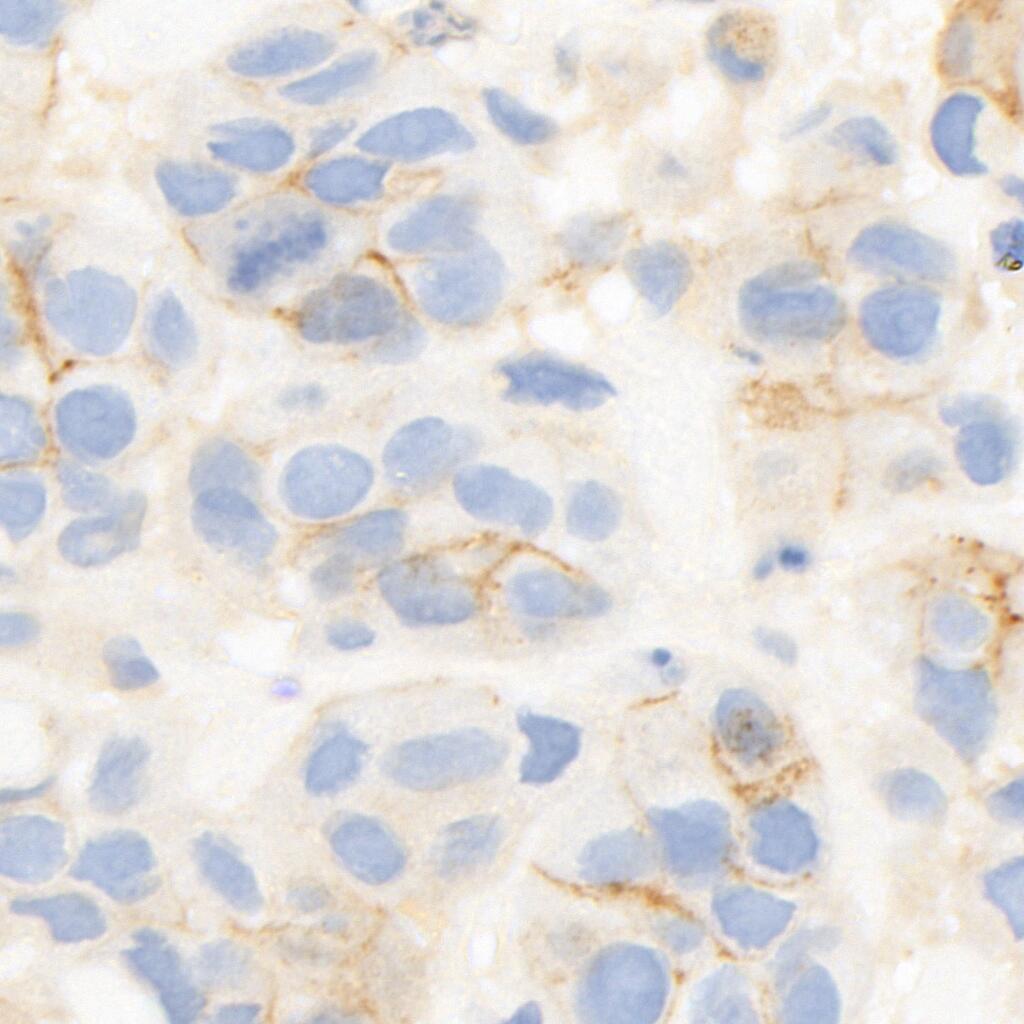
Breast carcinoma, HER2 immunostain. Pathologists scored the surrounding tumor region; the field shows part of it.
HER2 score of the region: 1+
Interpretation: negative